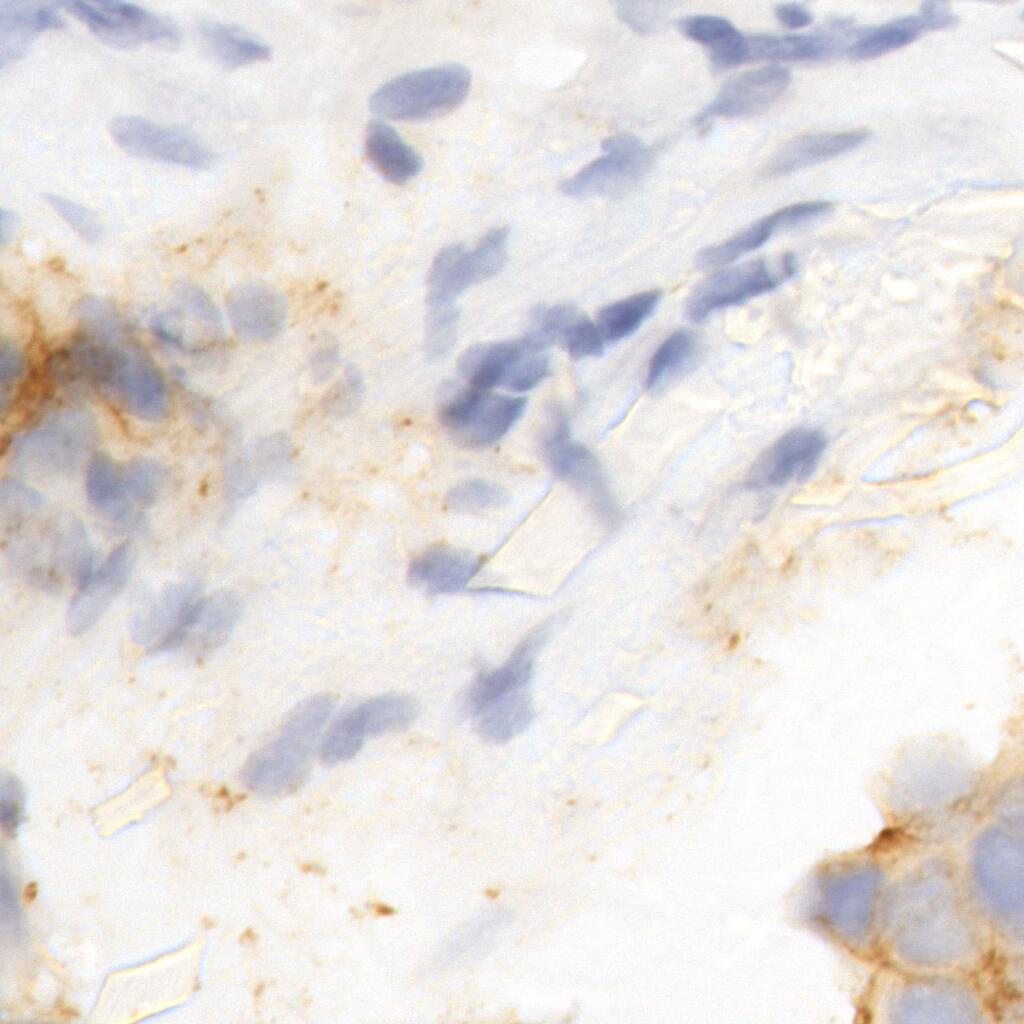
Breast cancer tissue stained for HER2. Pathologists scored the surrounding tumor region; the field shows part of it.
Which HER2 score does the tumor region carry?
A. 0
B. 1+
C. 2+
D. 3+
B. 1+